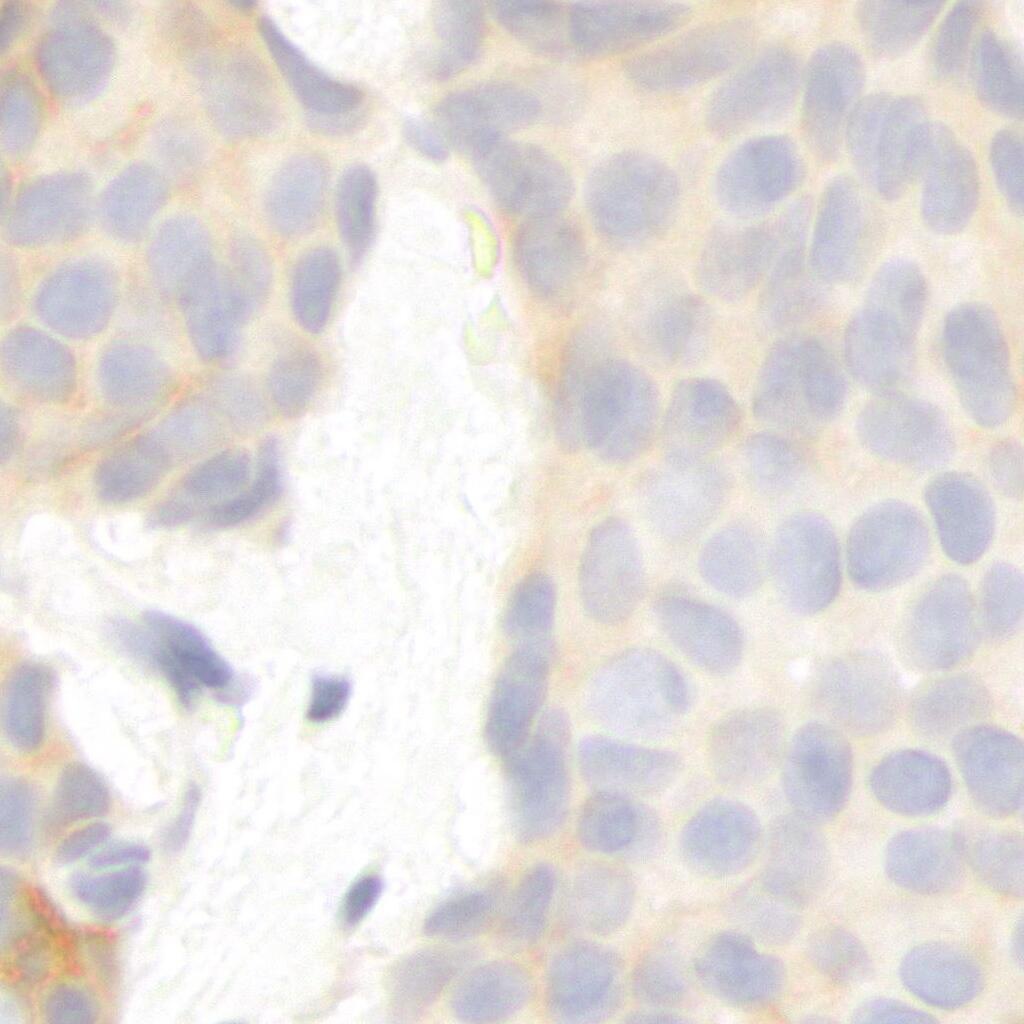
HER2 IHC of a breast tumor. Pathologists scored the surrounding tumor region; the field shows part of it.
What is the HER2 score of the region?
IHC score of the tumor region: 0, negative.